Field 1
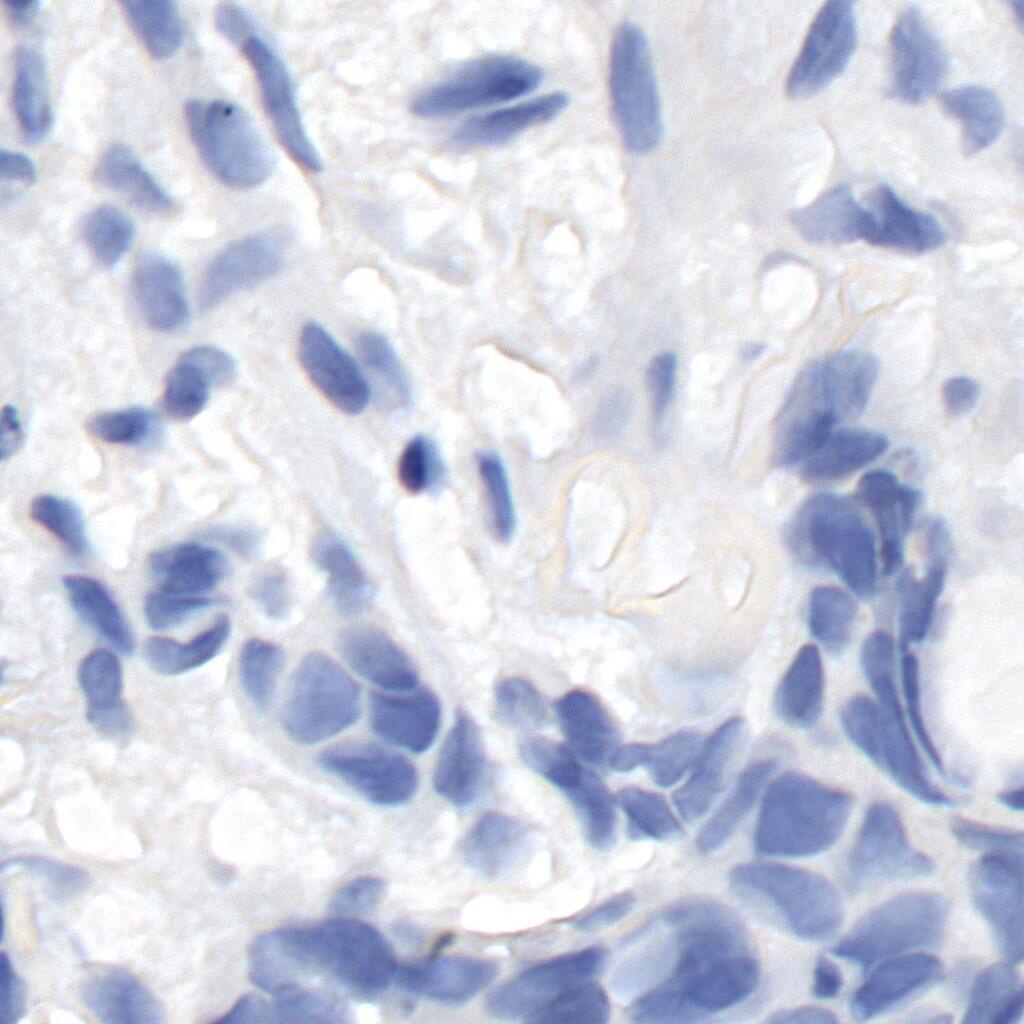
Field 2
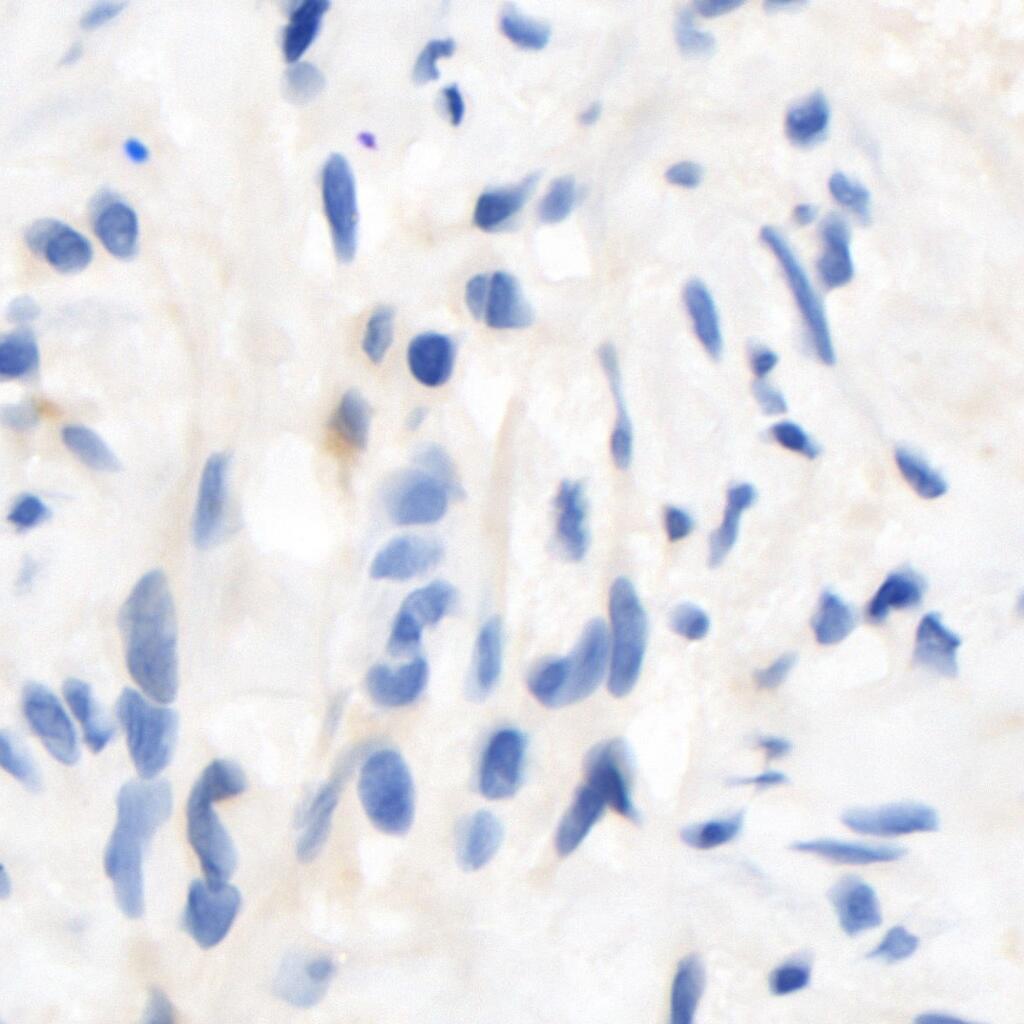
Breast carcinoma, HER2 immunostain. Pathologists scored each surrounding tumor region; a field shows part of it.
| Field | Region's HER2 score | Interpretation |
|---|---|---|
| 1 | 0 | negative |
| 2 | 0 | negative |